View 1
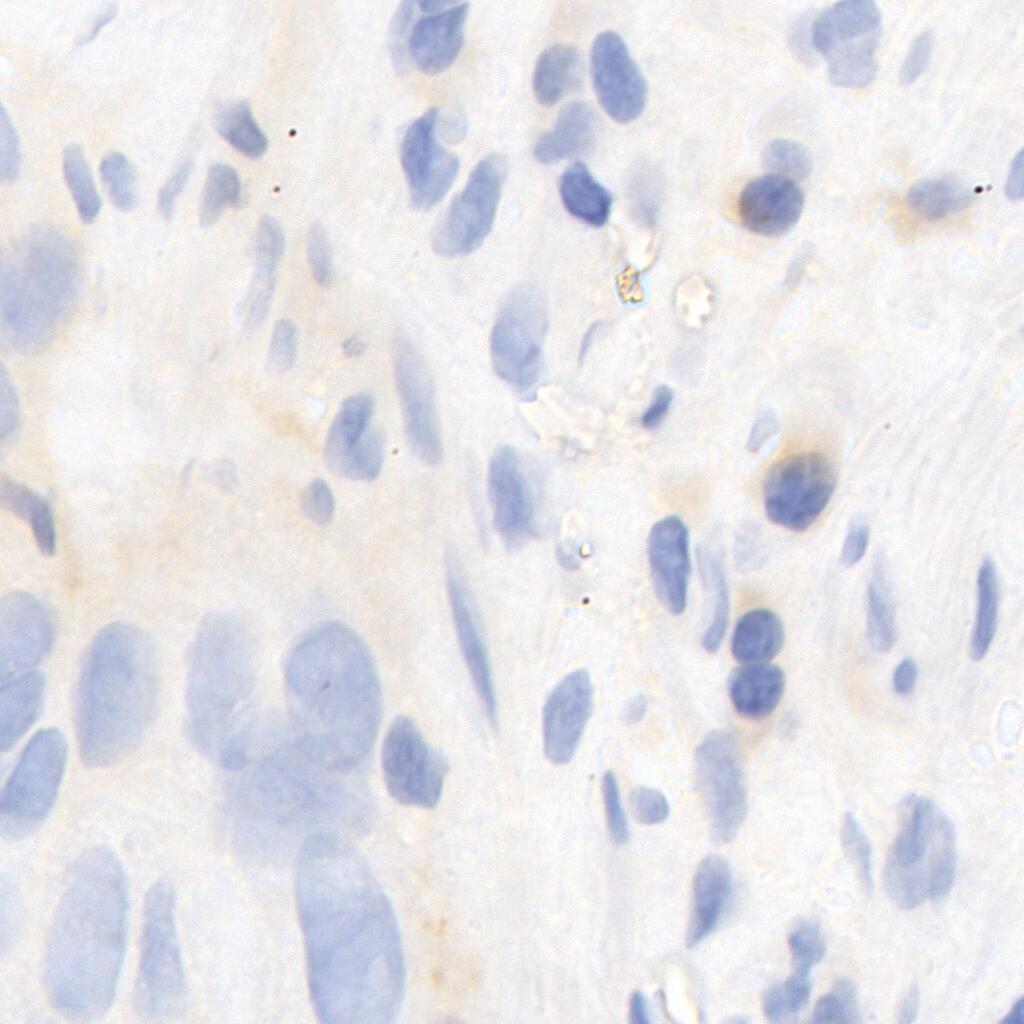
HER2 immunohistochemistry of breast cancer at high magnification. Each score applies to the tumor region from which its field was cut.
{"region_her2_ihc_score": "0", "interpretation": "negative"}
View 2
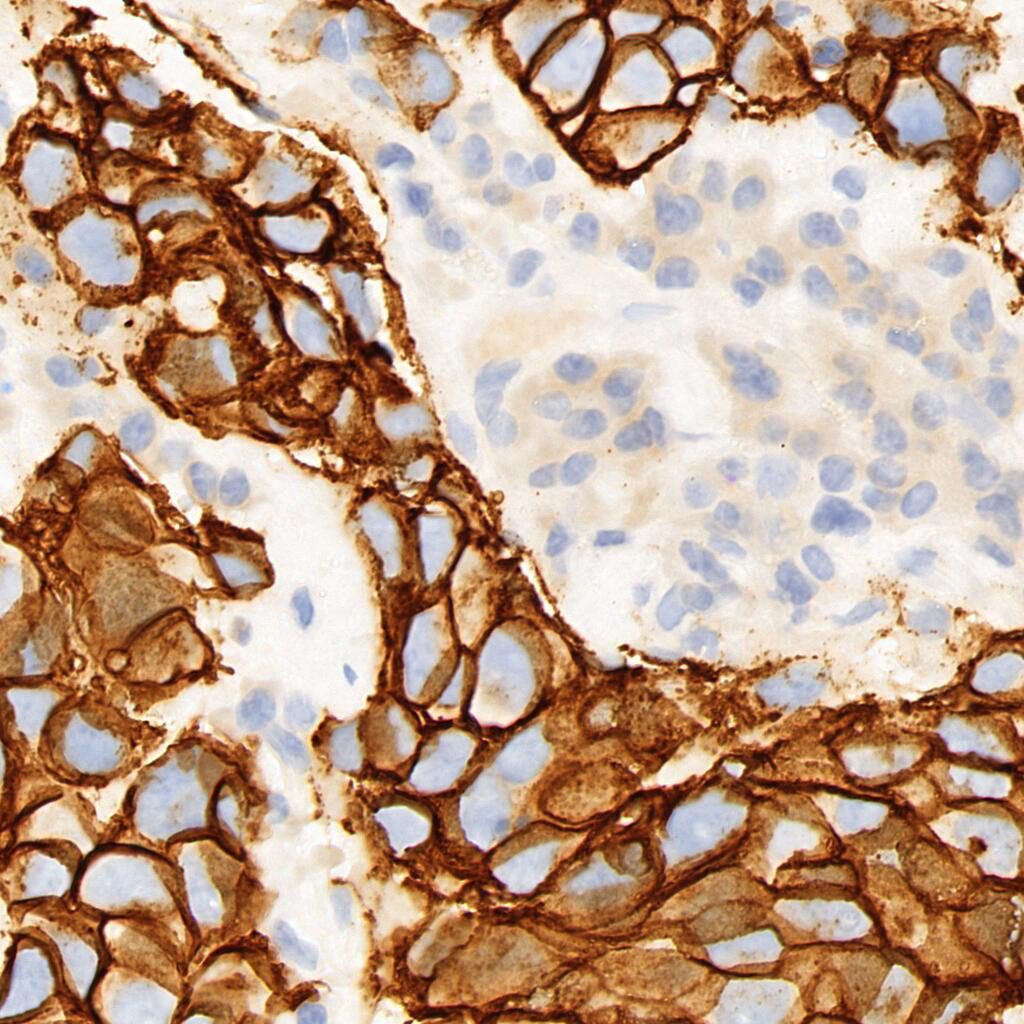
{"region_her2_score": "3+", "interpretation": "positive"}
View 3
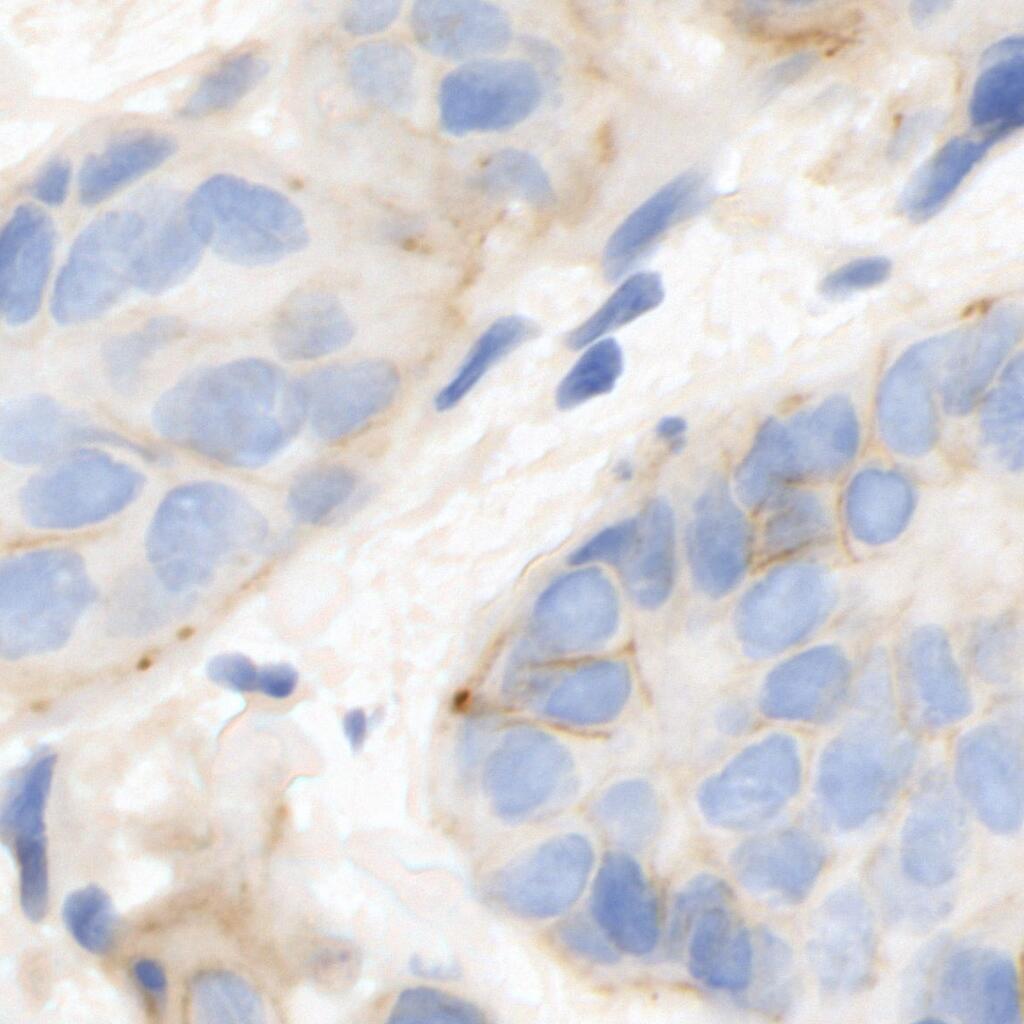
{"region_her2_score": "1+", "interpretation": "negative"}